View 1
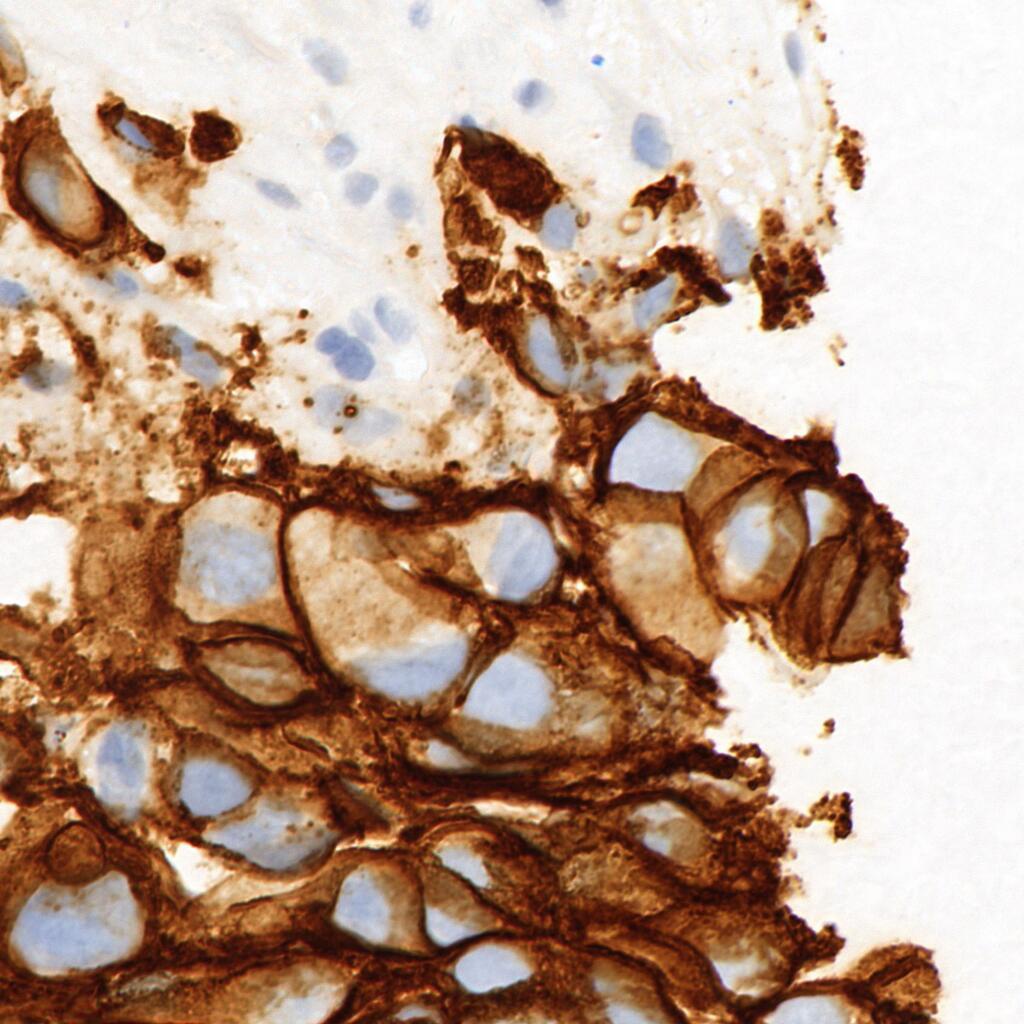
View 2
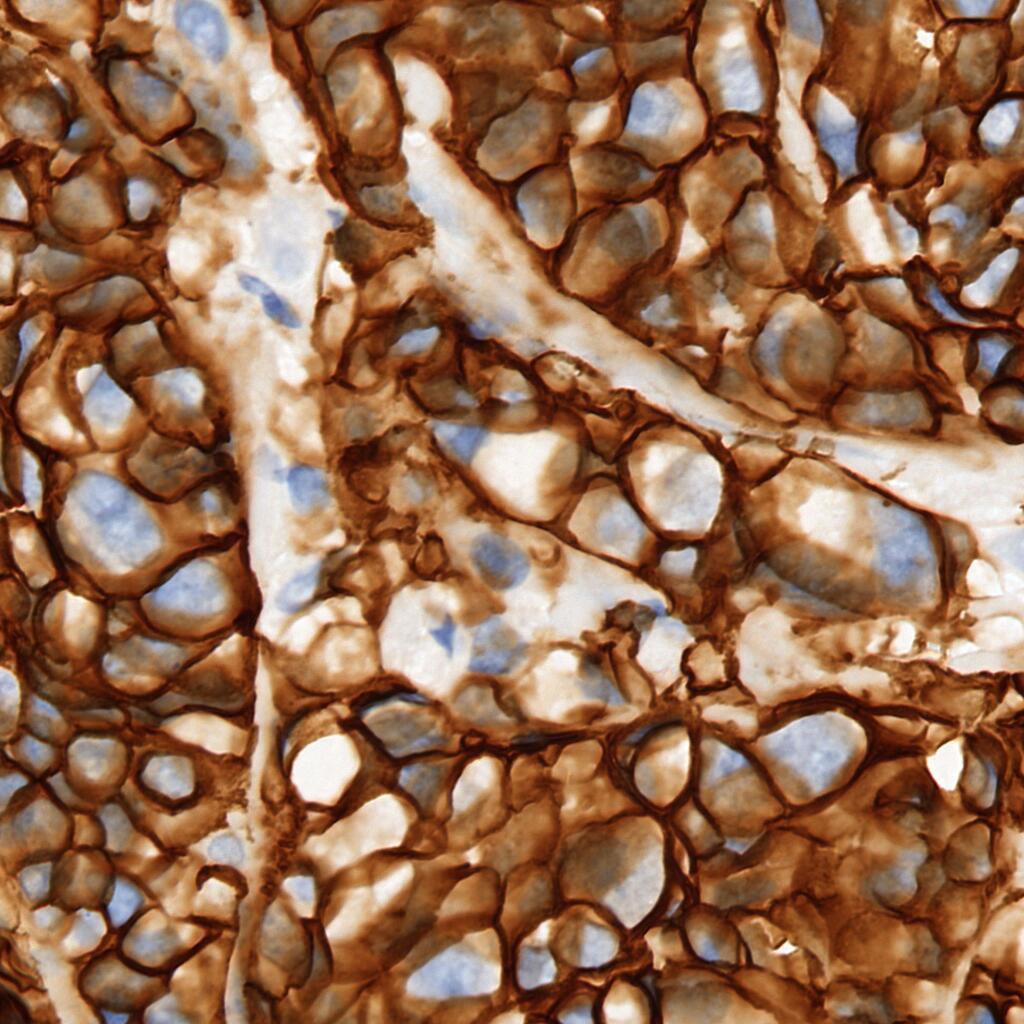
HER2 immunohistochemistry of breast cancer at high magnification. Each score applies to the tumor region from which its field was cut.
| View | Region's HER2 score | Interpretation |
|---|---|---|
| 1 | 3+ | positive |
| 2 | 3+ | positive |